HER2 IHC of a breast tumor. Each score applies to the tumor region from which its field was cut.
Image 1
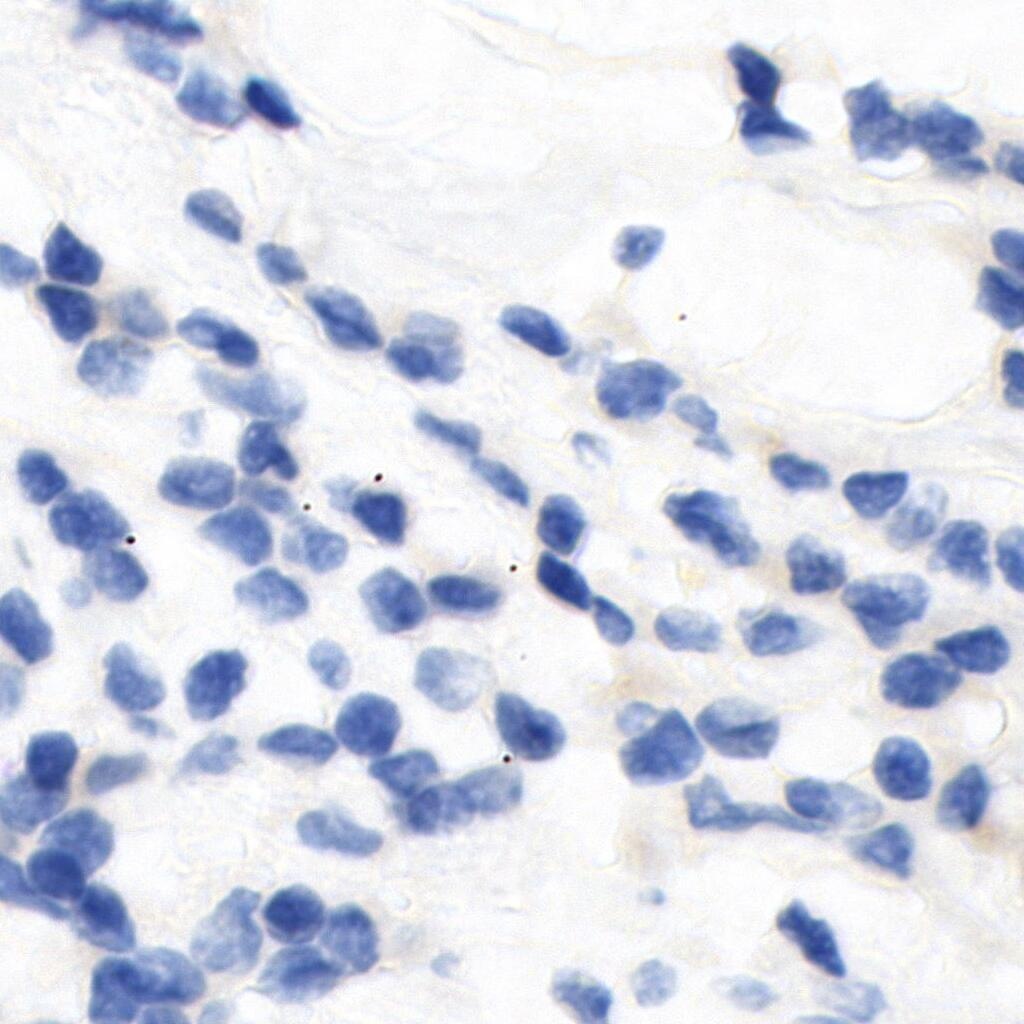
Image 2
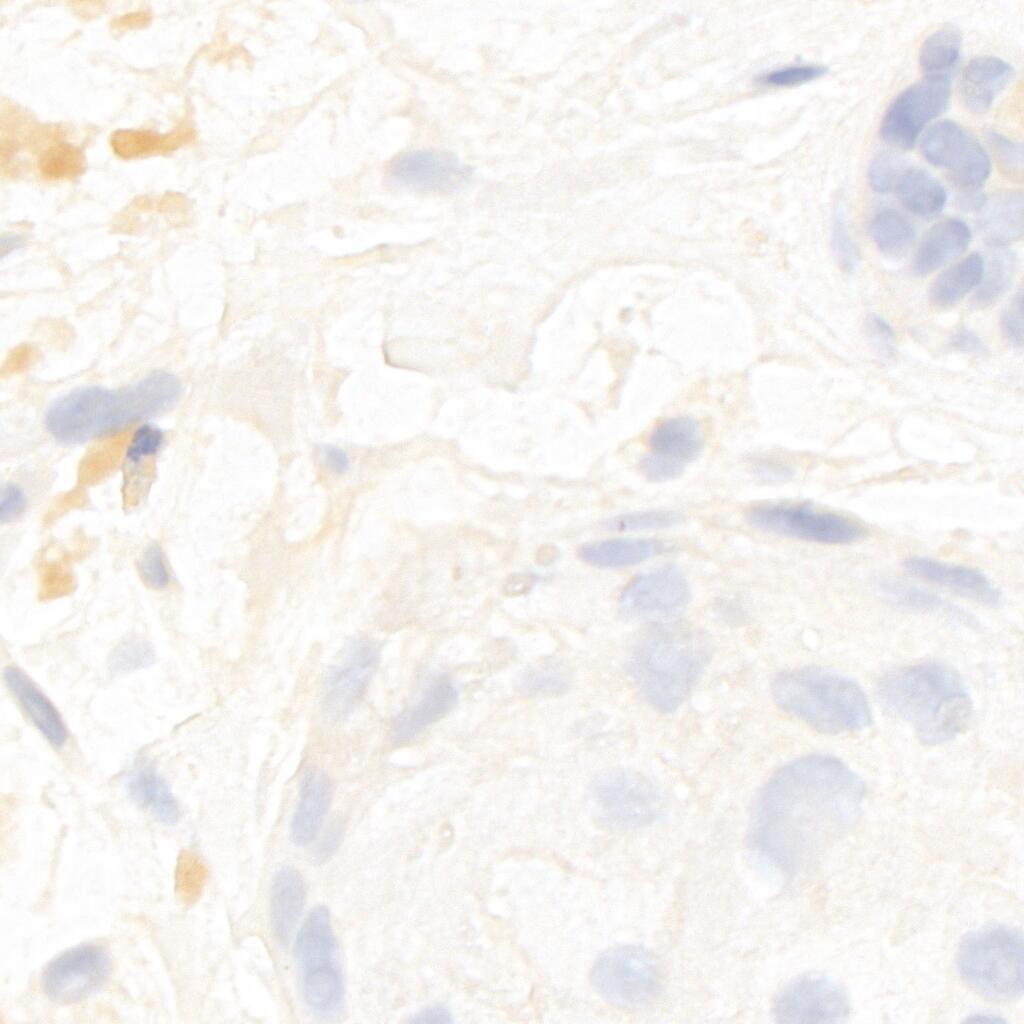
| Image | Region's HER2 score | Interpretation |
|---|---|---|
| 1 | 0 | negative |
| 2 | 0 | negative |